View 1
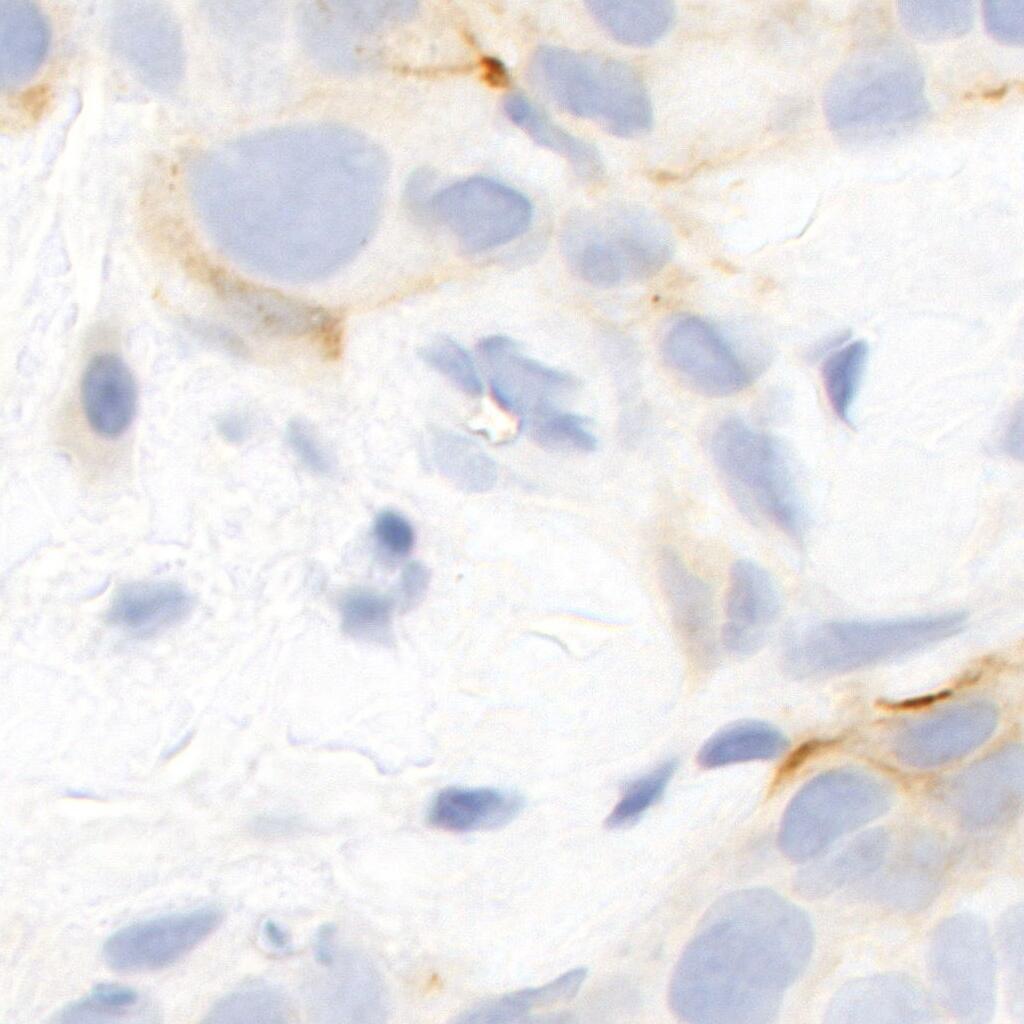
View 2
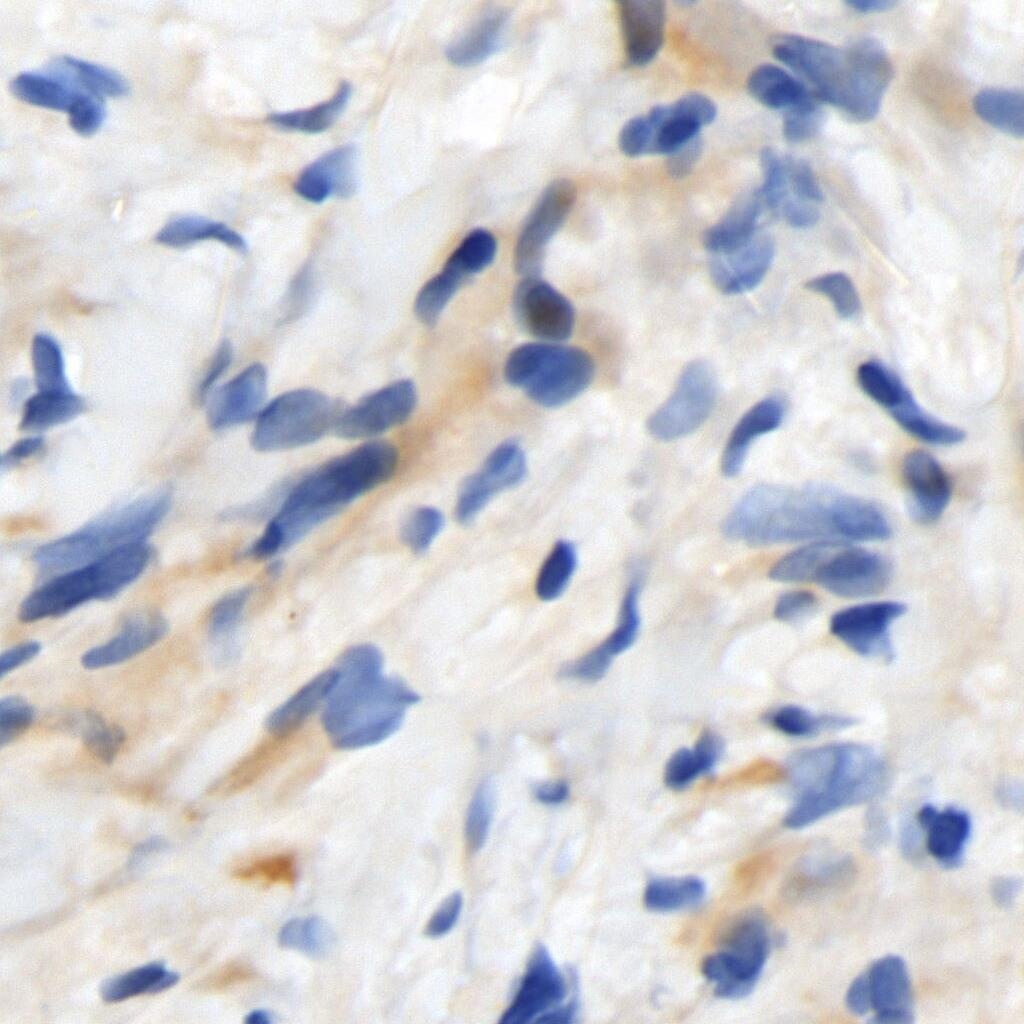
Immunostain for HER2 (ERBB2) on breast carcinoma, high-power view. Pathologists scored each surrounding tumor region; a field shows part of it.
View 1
The region is negative for HER2 by immunohistochemistry (score 1+).
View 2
The region is negative for HER2 by immunohistochemistry (score 0).